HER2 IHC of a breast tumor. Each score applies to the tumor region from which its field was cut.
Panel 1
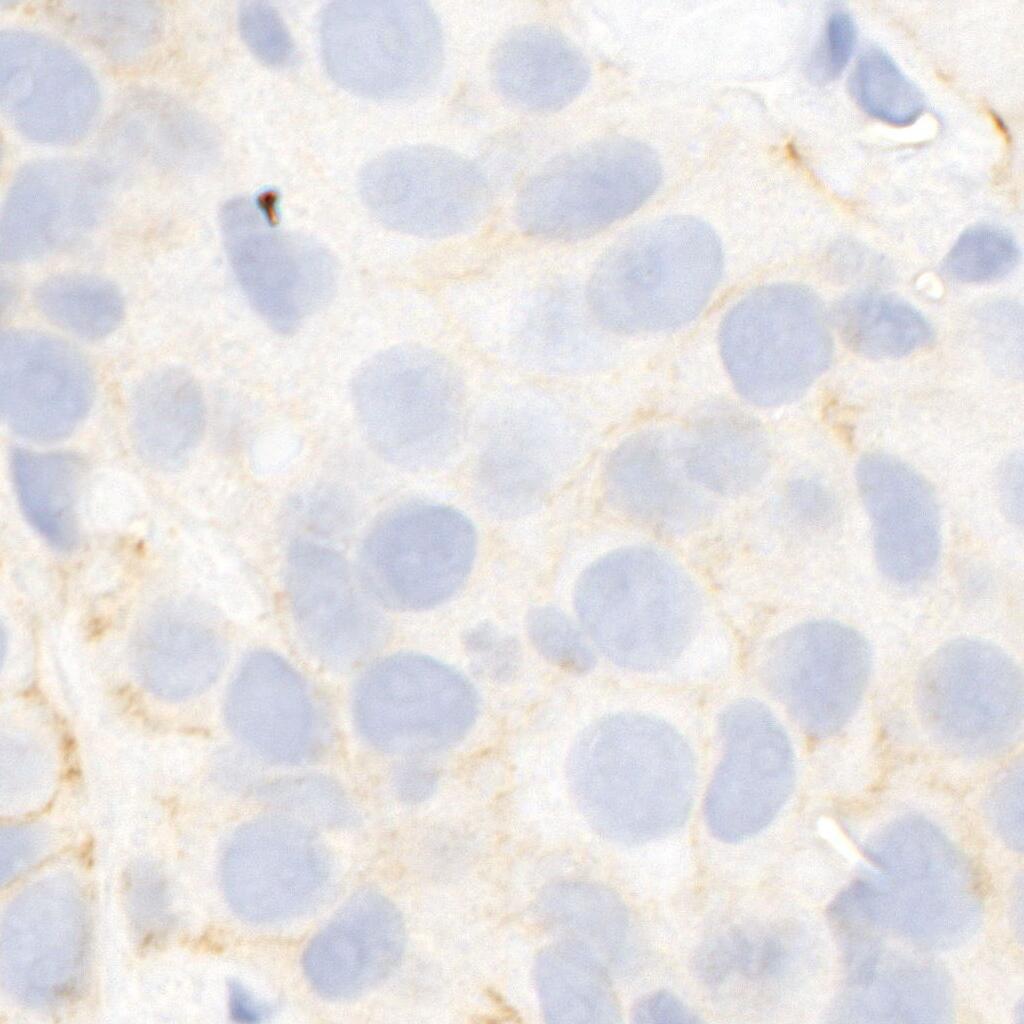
The region scores 1+, a score defined as faint or weak, incomplete membrane staining. The result is negative.
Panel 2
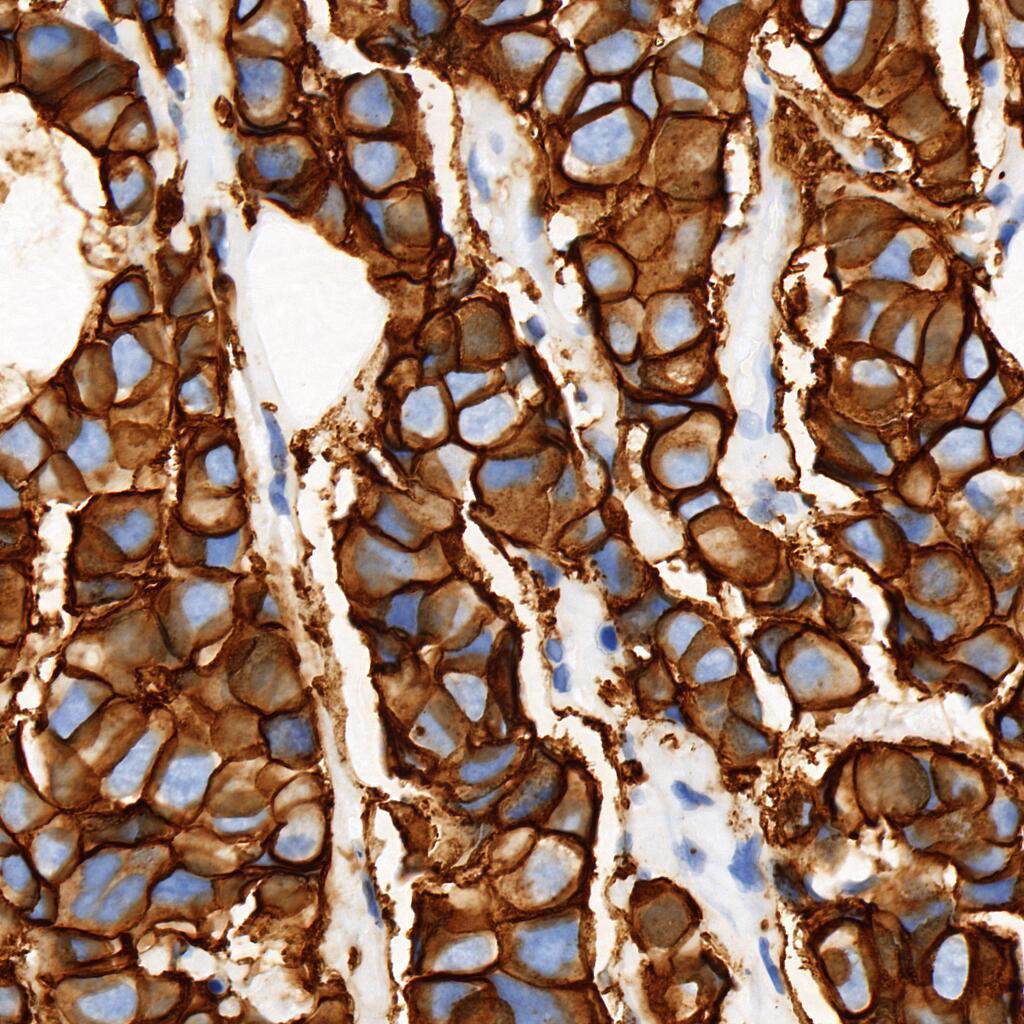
The region is positive for HER2 by immunohistochemistry (score 3+).